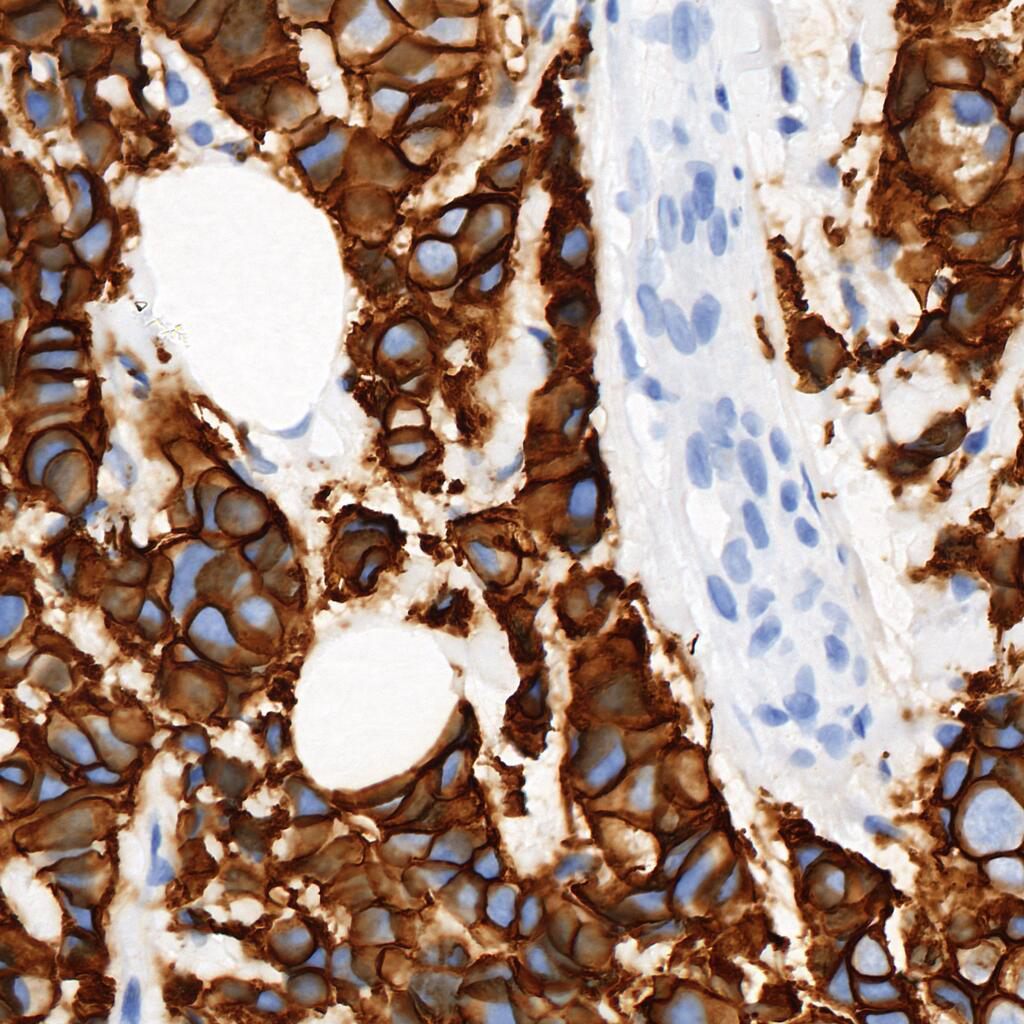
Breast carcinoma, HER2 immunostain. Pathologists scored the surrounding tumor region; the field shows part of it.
The region scores 3+, which is positive.